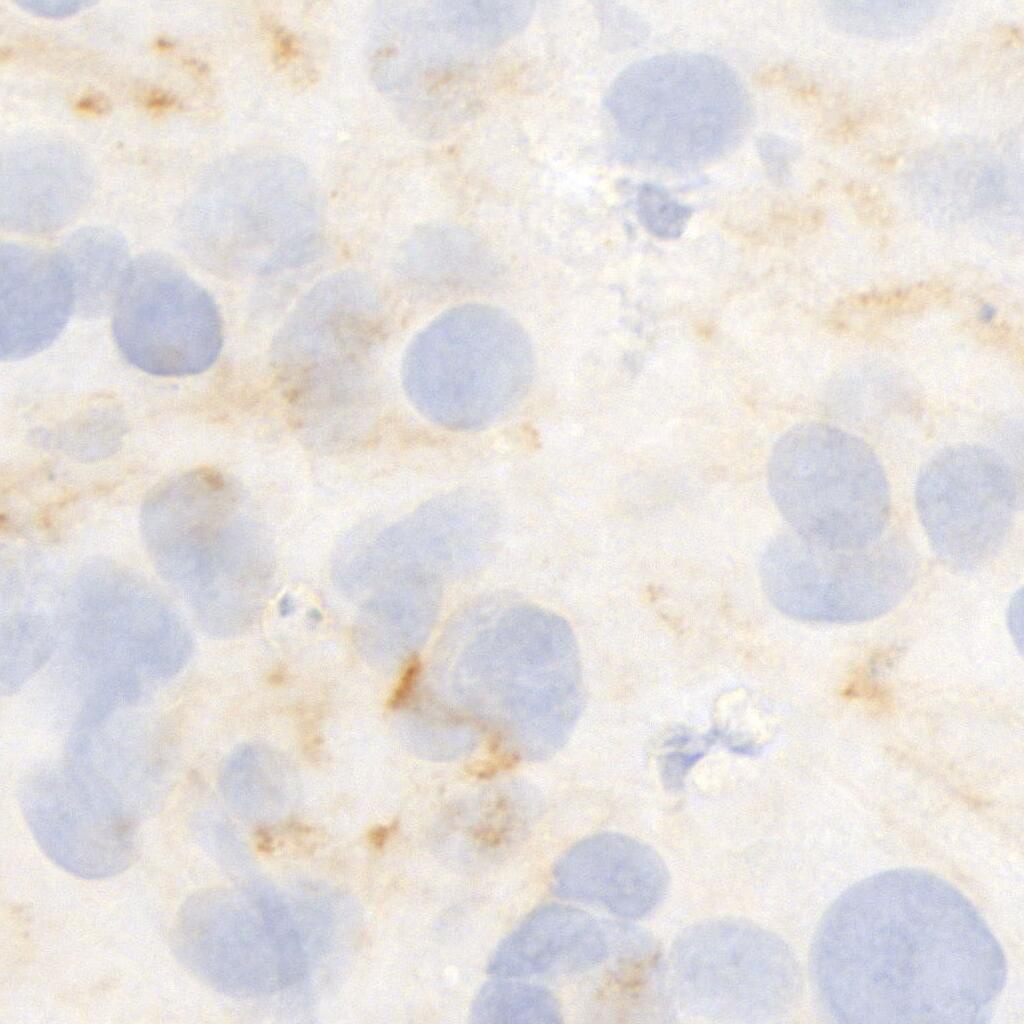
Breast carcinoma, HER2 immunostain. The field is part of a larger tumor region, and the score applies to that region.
Region's HER2 IHC score: 1+, negative.